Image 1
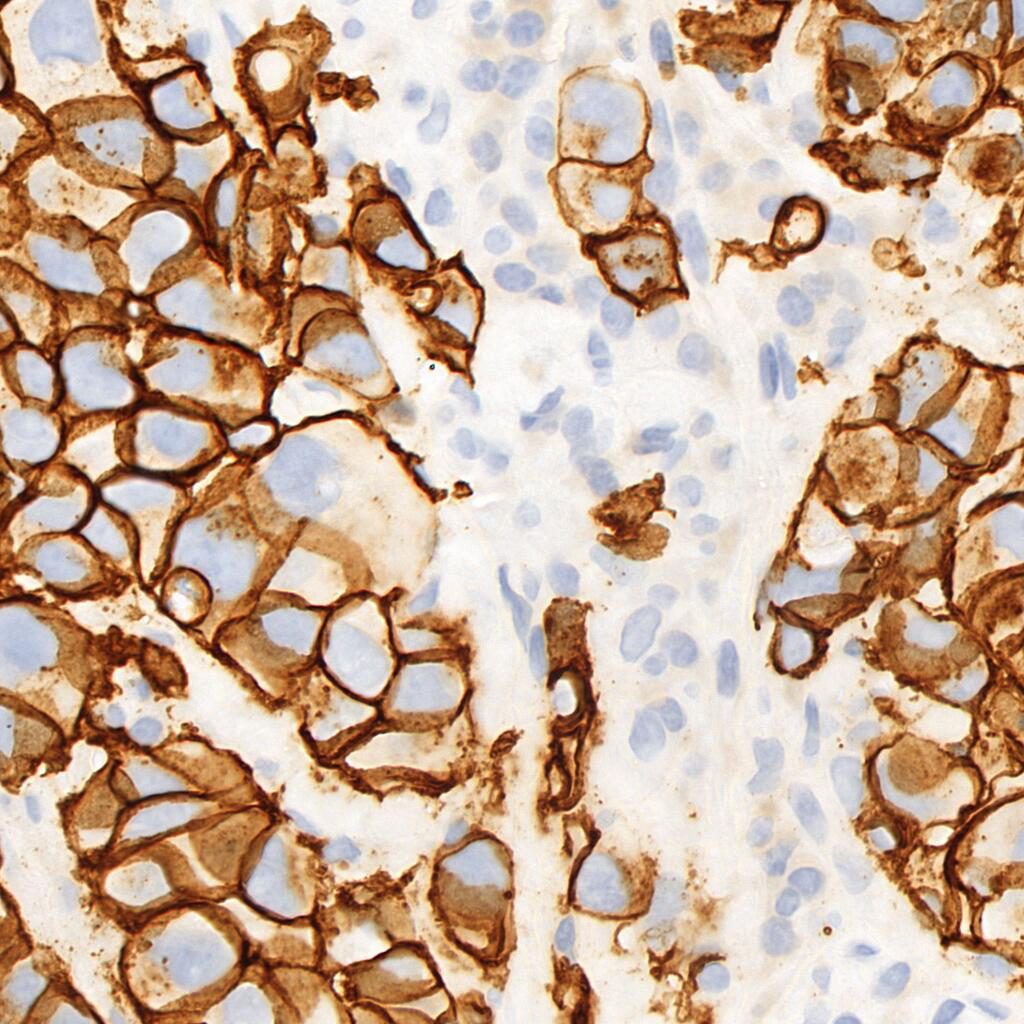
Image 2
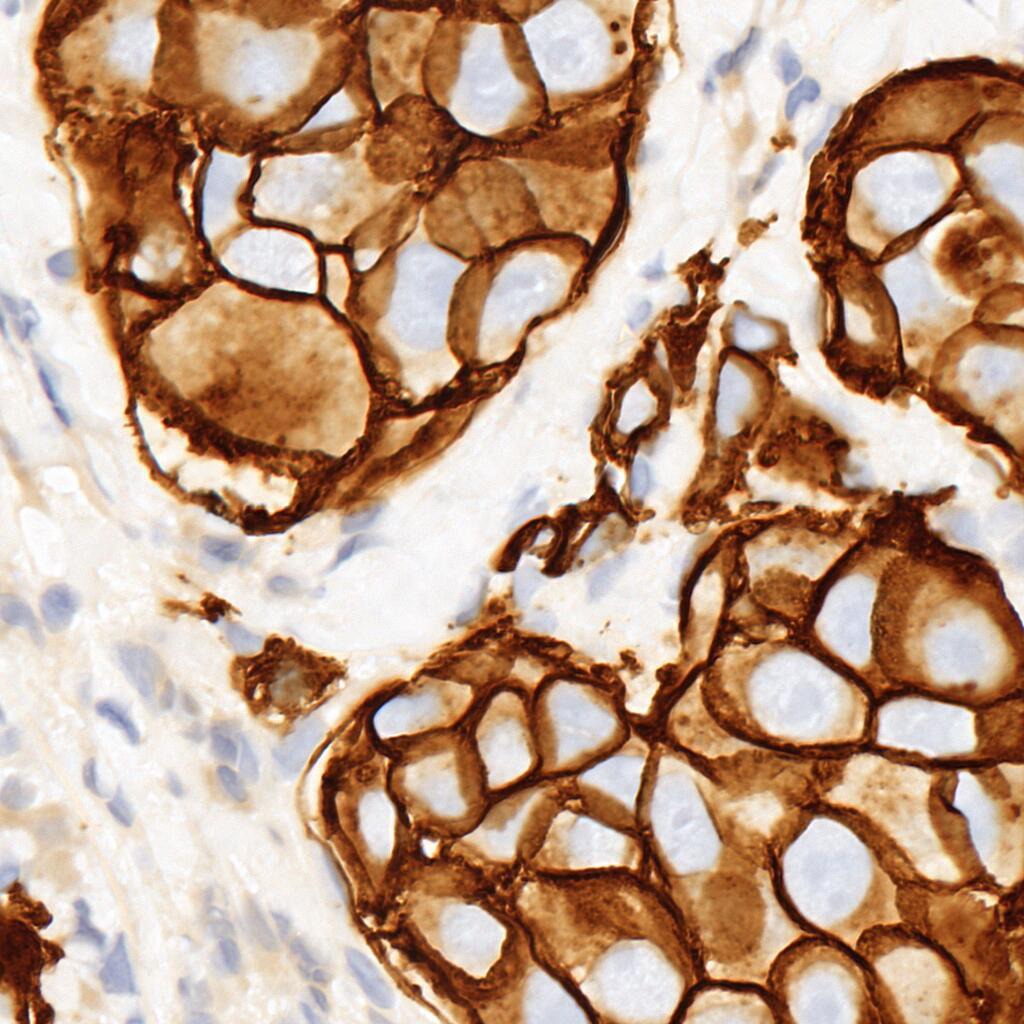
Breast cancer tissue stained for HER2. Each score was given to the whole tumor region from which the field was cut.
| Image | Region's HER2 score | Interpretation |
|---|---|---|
| 1 | 3+ | positive |
| 2 | 3+ | positive |